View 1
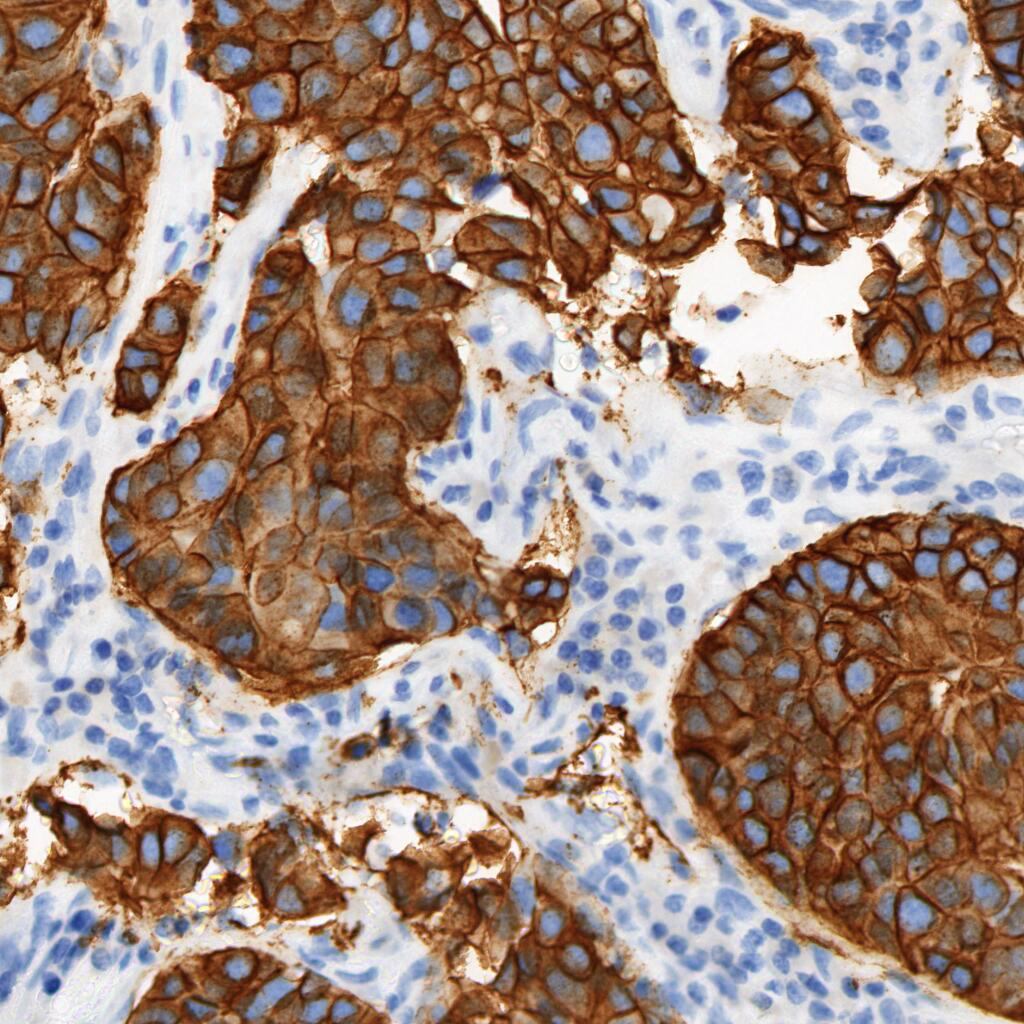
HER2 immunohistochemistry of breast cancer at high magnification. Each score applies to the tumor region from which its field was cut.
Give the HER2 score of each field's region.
The region scores 3+, which is positive.
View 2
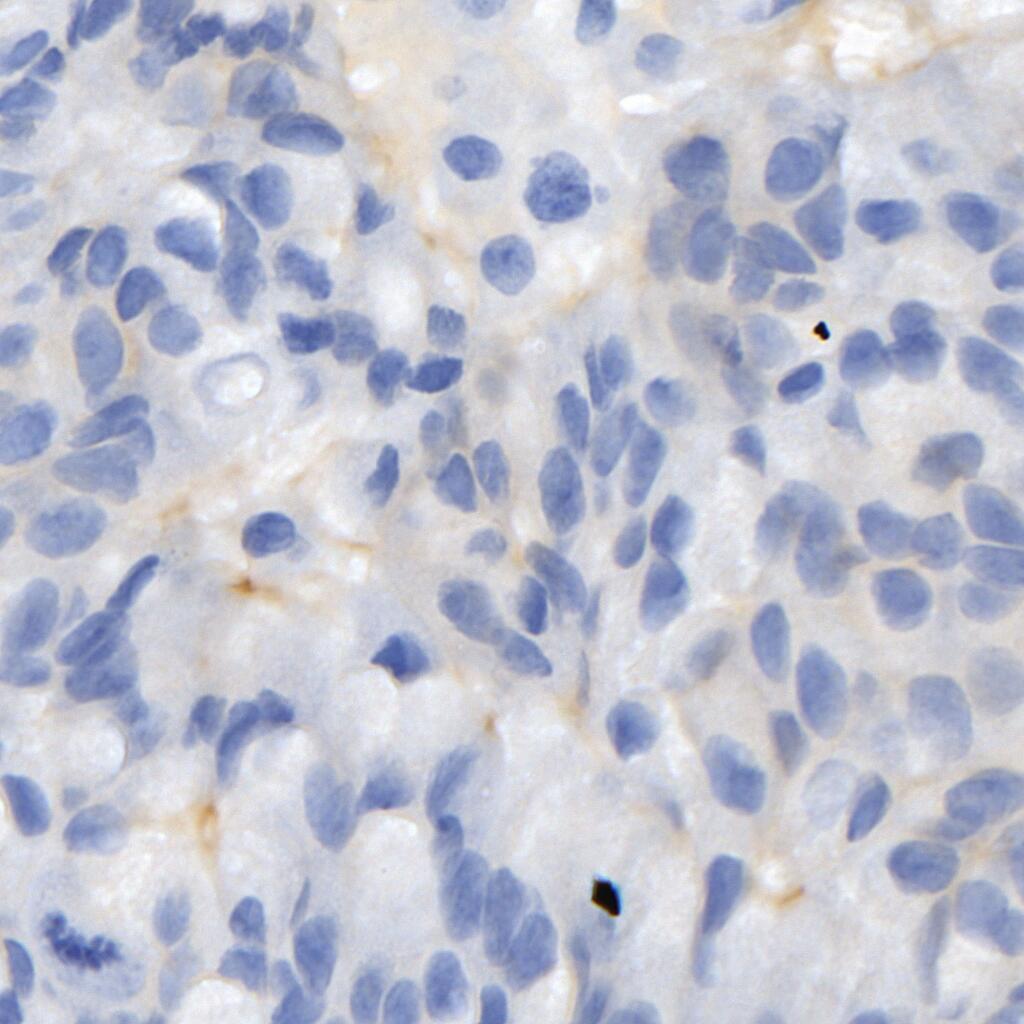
The region is negative for HER2 by immunohistochemistry (score 0).